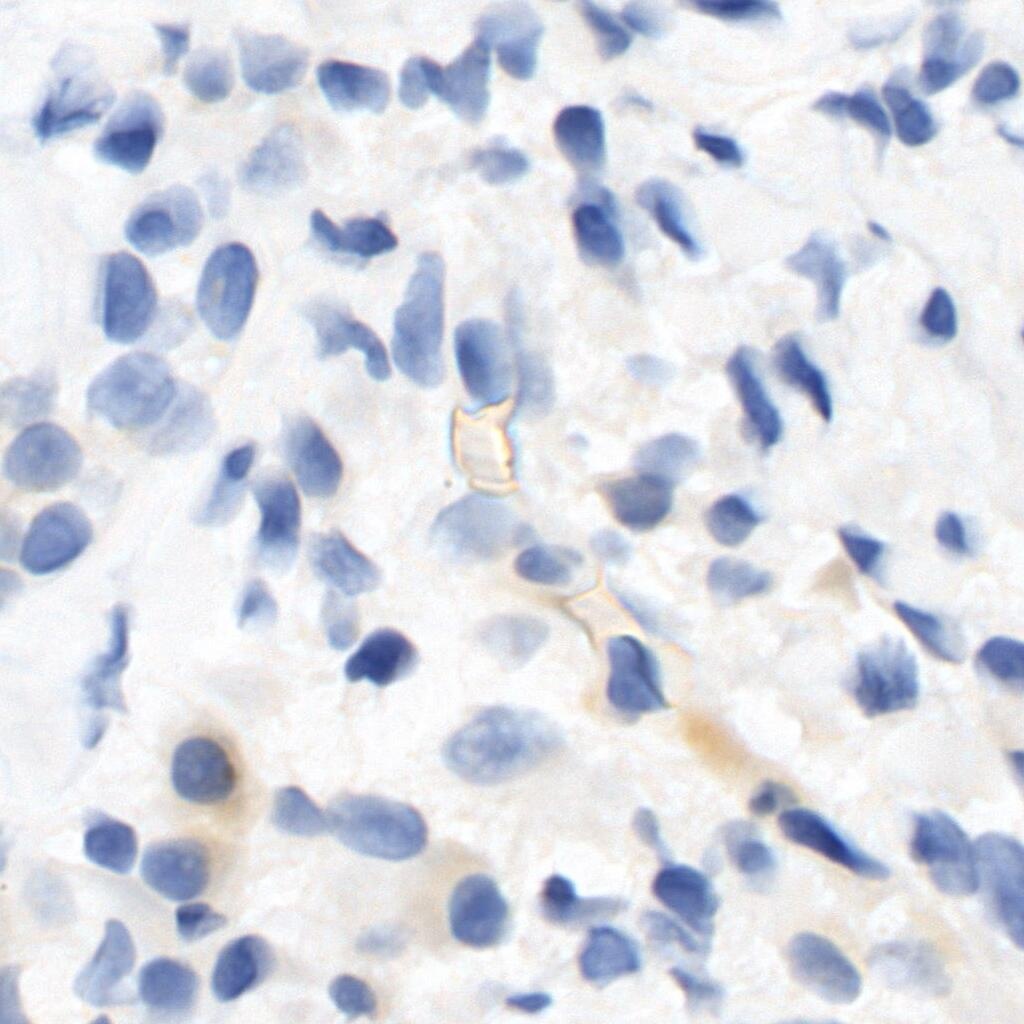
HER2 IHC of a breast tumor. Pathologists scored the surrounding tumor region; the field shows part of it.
IHC score of the tumor region: 0
Interpretation: negative